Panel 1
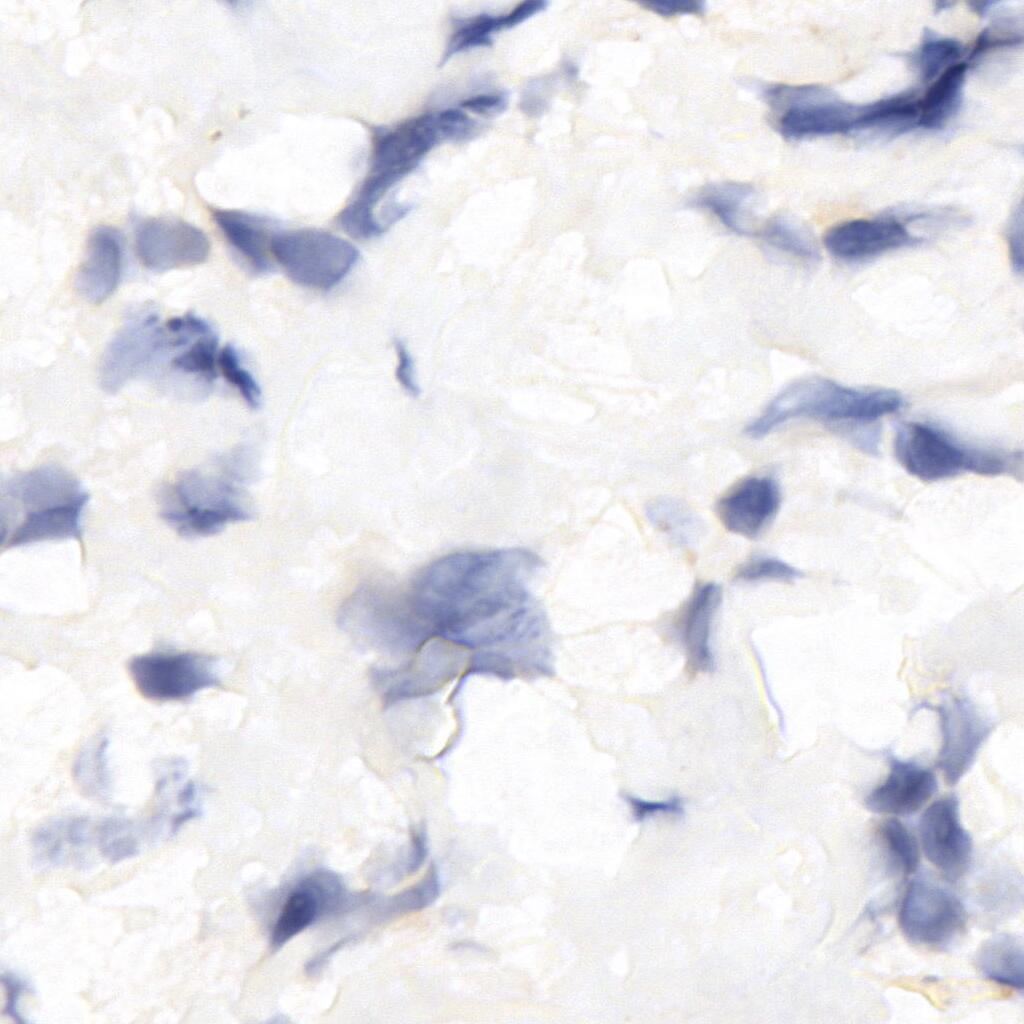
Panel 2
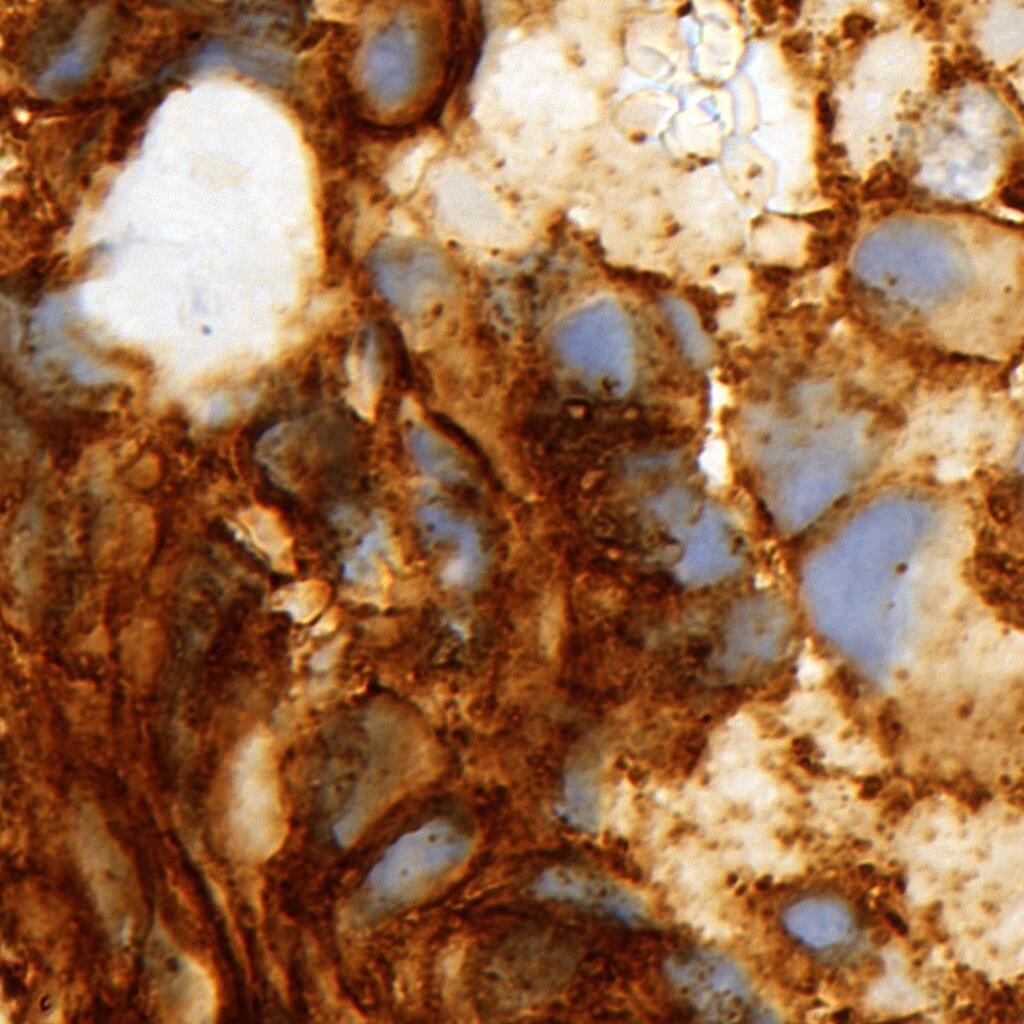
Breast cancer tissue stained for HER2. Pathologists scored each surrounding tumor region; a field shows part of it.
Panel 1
IHC score of the tumor region: 0
Interpretation: negative
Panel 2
HER2 score of the region: 3+
Interpretation: positive